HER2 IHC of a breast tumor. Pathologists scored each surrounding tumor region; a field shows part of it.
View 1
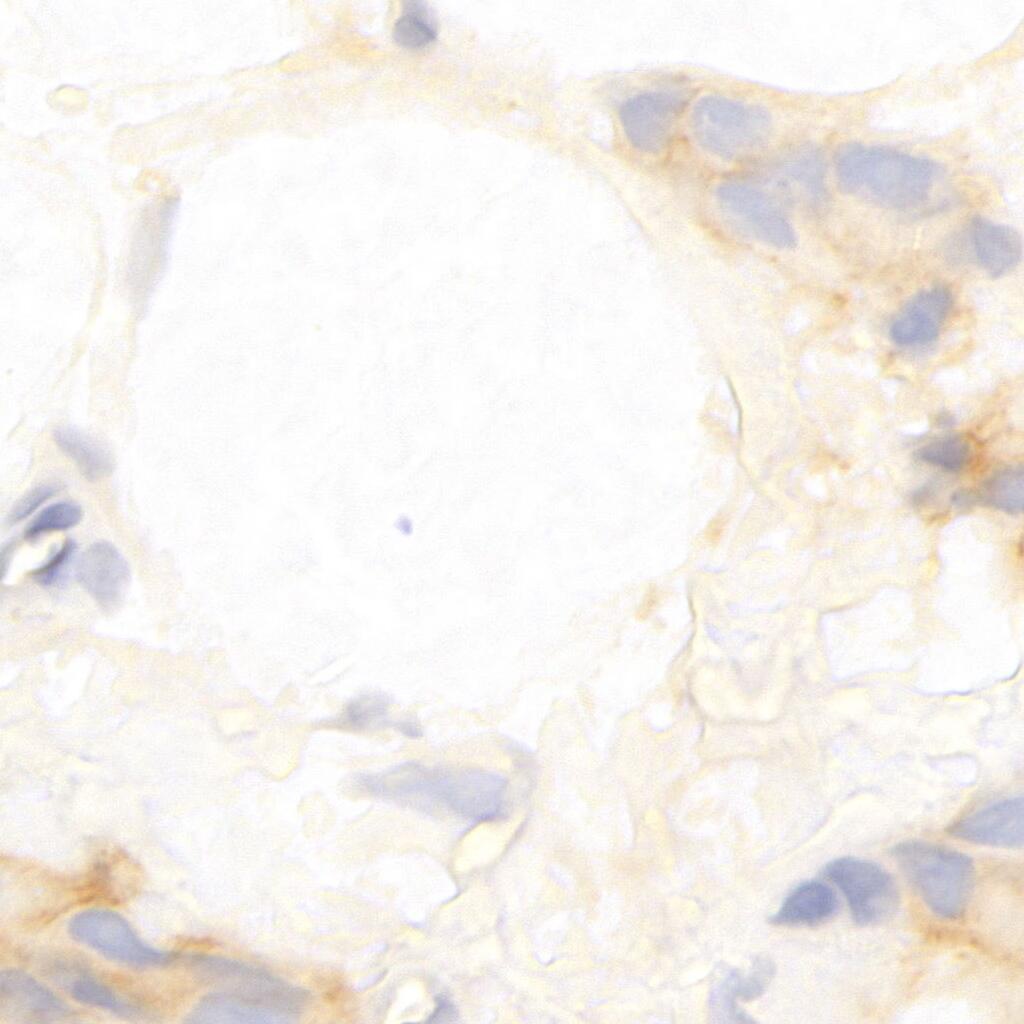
{"region_her2_score": "1+", "interpretation": "negative"}
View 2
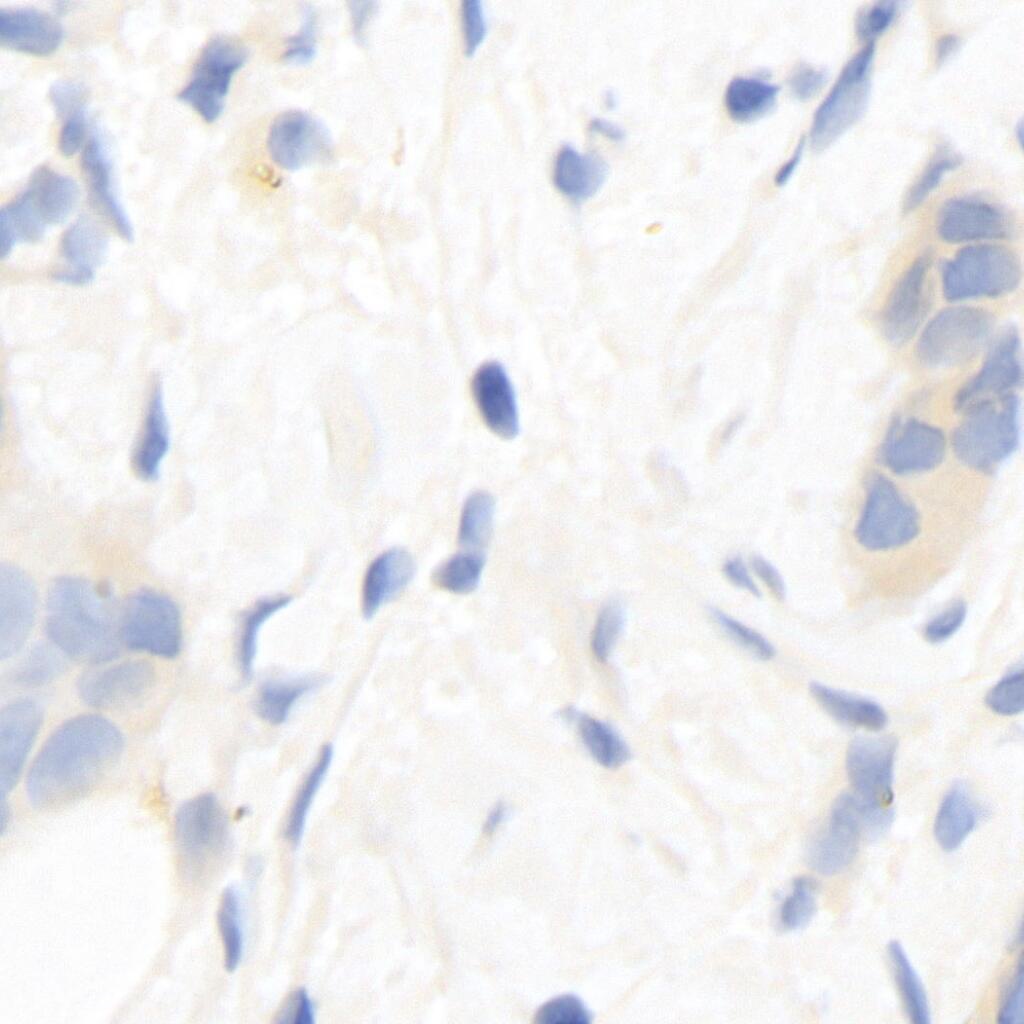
{"region_her2_score": "0", "interpretation": "negative"}